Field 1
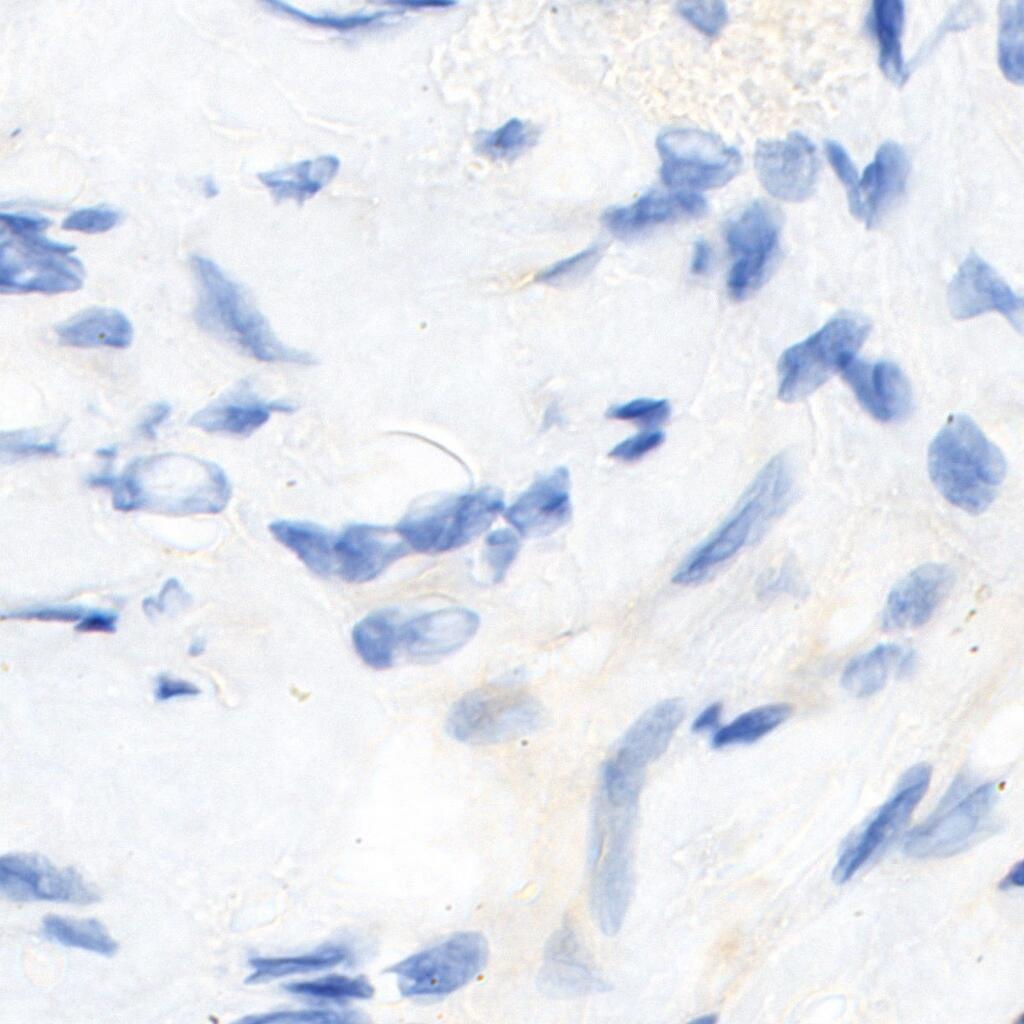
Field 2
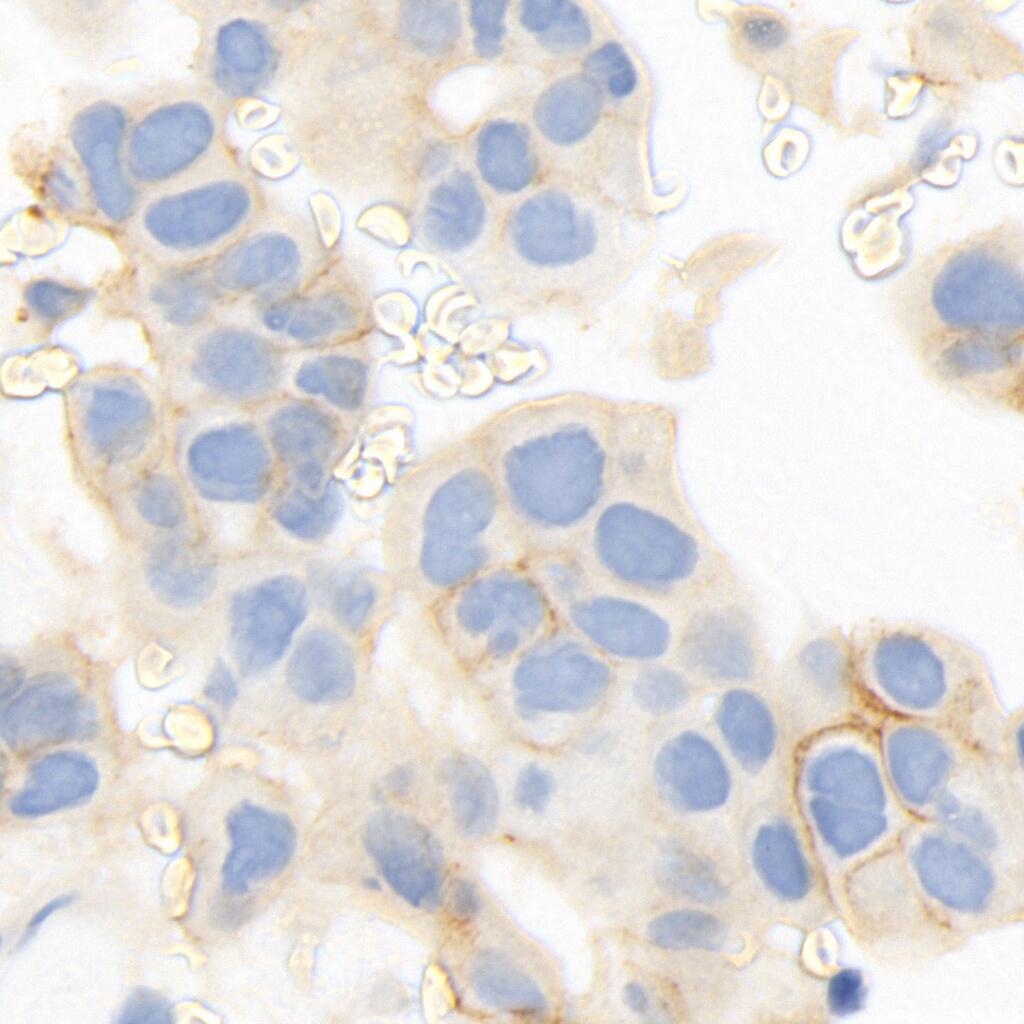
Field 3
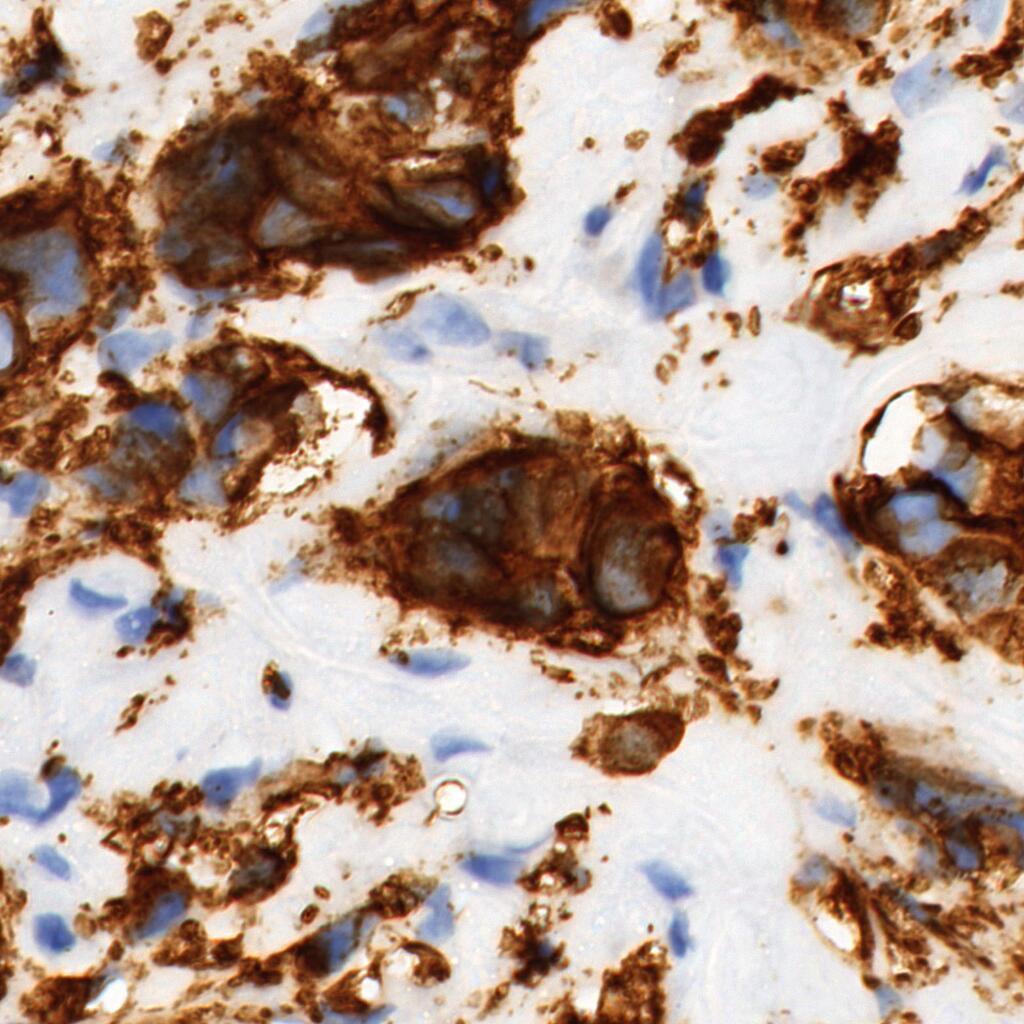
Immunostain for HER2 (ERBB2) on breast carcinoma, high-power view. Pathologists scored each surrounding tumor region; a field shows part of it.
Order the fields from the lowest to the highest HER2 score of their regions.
Field 1 (0), Field 2 (1+), Field 3 (3+).
Field 1: negative.
Field 2: negative.
Field 3: positive.